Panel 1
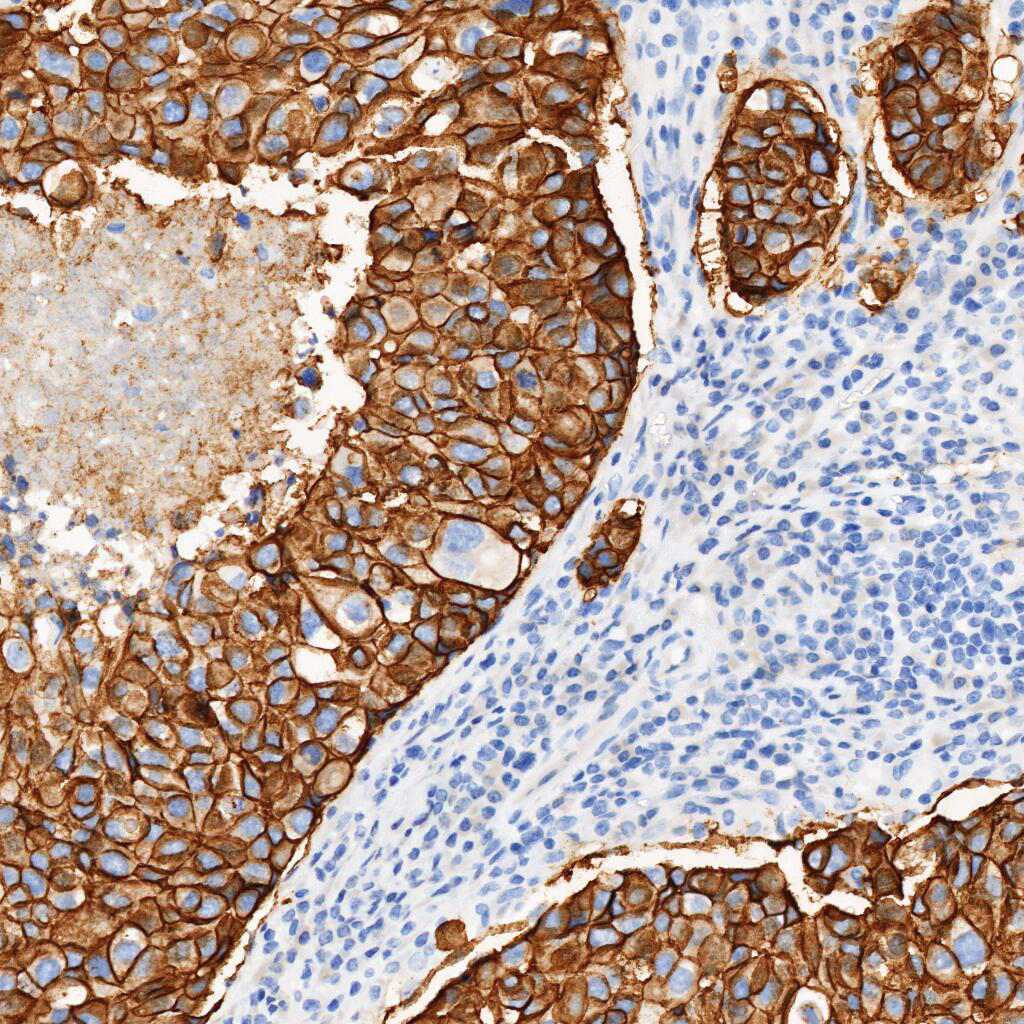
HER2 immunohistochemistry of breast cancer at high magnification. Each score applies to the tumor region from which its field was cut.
The region scores 3+, a score defined as strong, complete circumferential membrane staining in more than 10% of tumor cells. The result is positive.
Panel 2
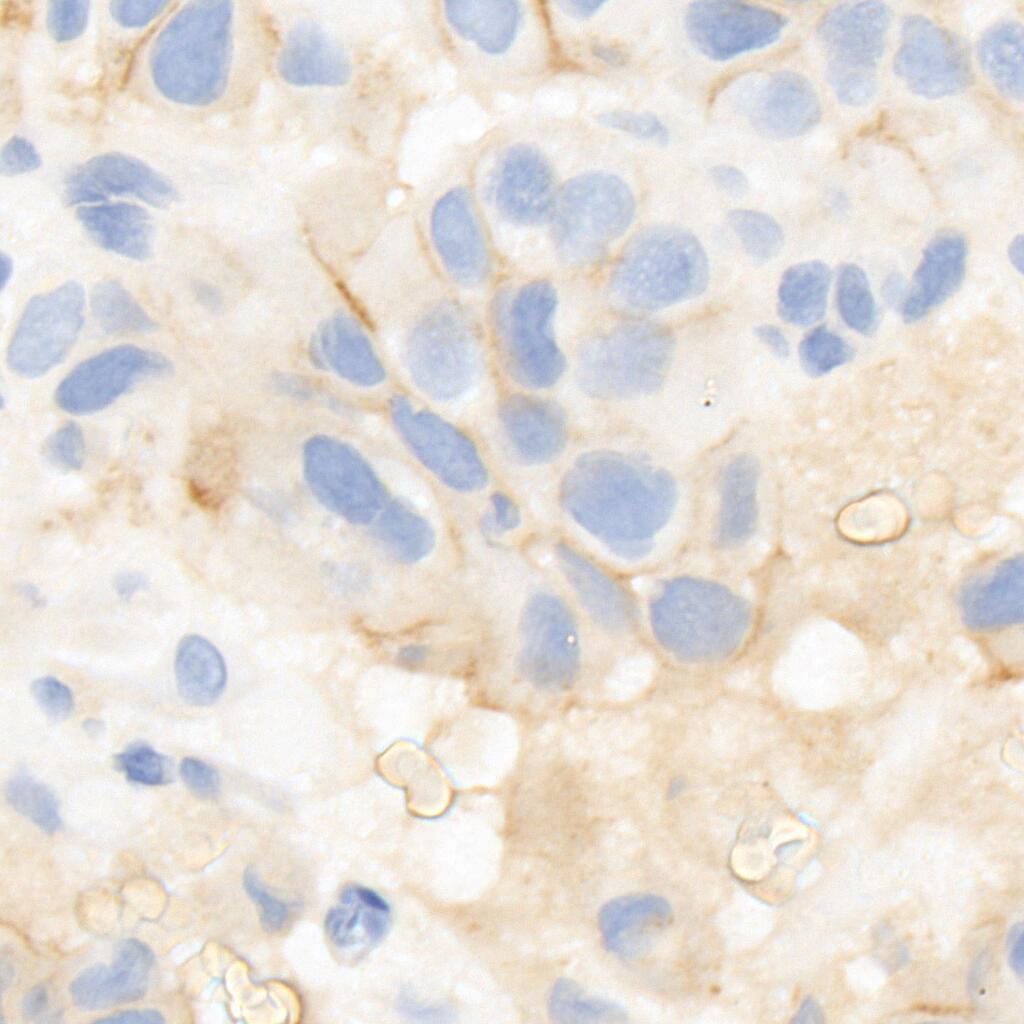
Region's HER2 IHC score: 1+, negative. This score means faint or weak, incomplete membrane staining.